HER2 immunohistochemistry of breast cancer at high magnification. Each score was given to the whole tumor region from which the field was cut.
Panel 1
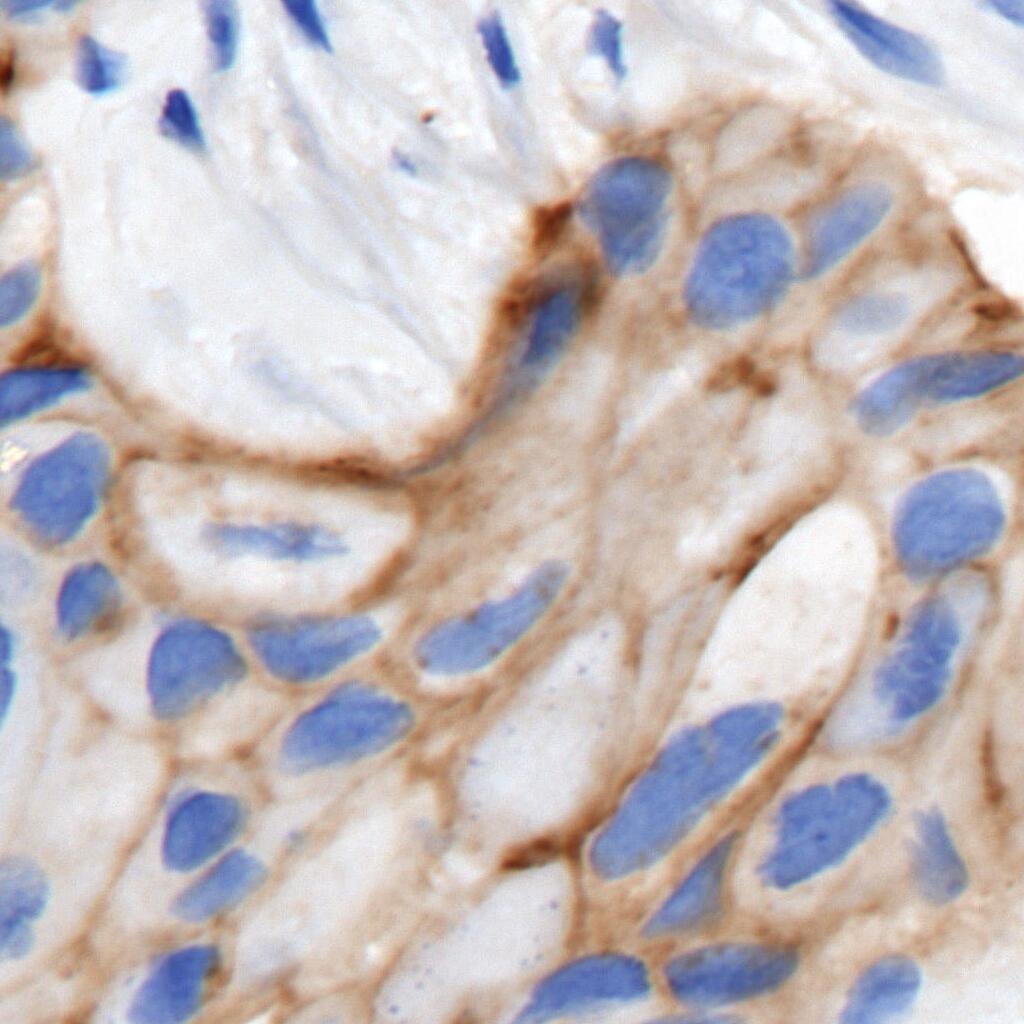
HER2 score of the region: 2+
Interpretation: equivocal
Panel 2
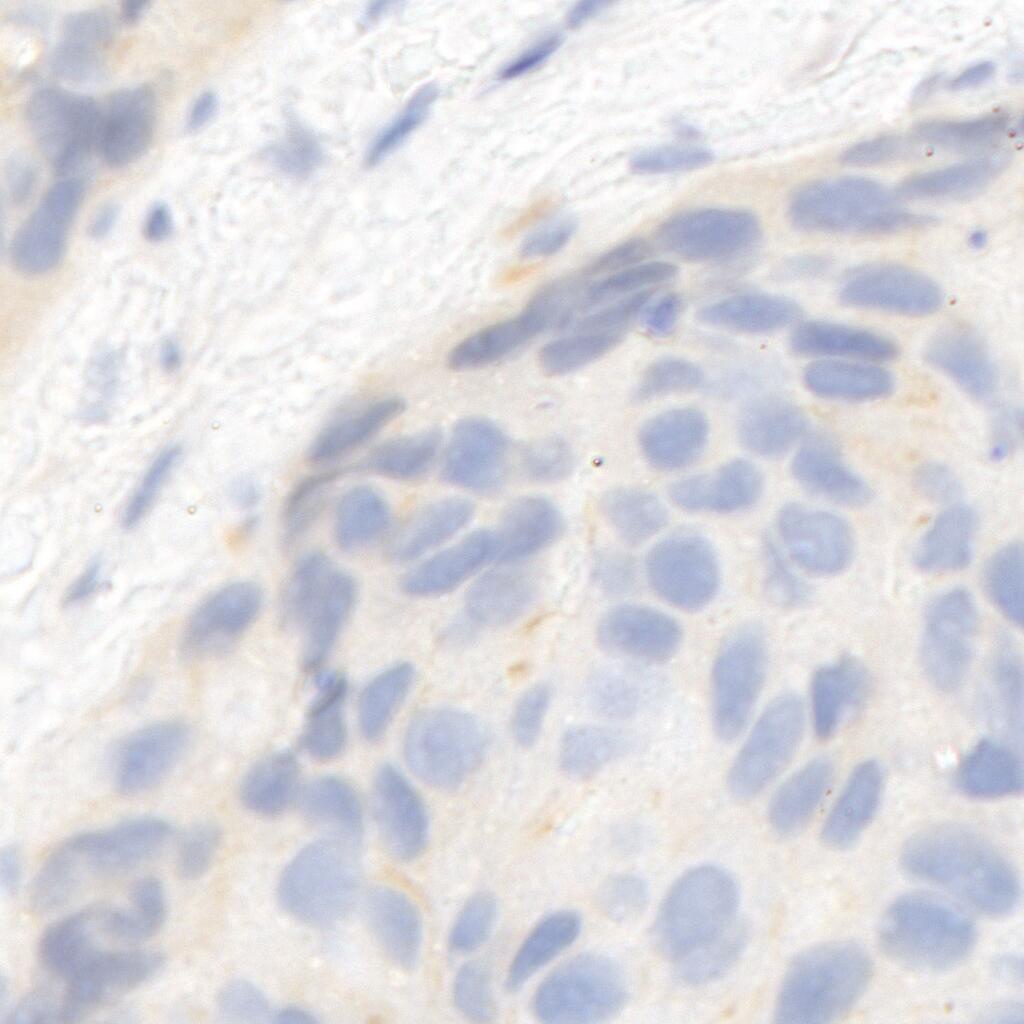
IHC score of the tumor region: 0
Interpretation: negative
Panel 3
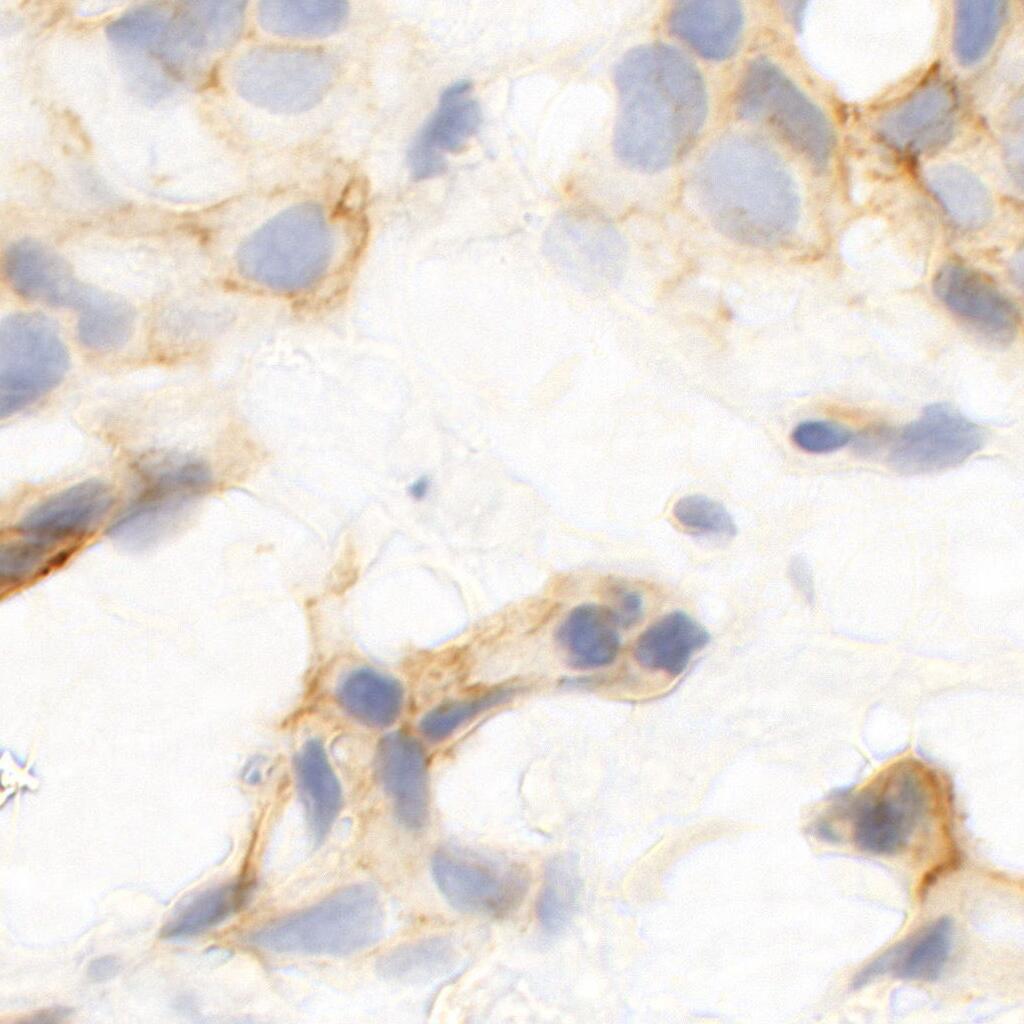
IHC score of the tumor region: 1+
Interpretation: negative
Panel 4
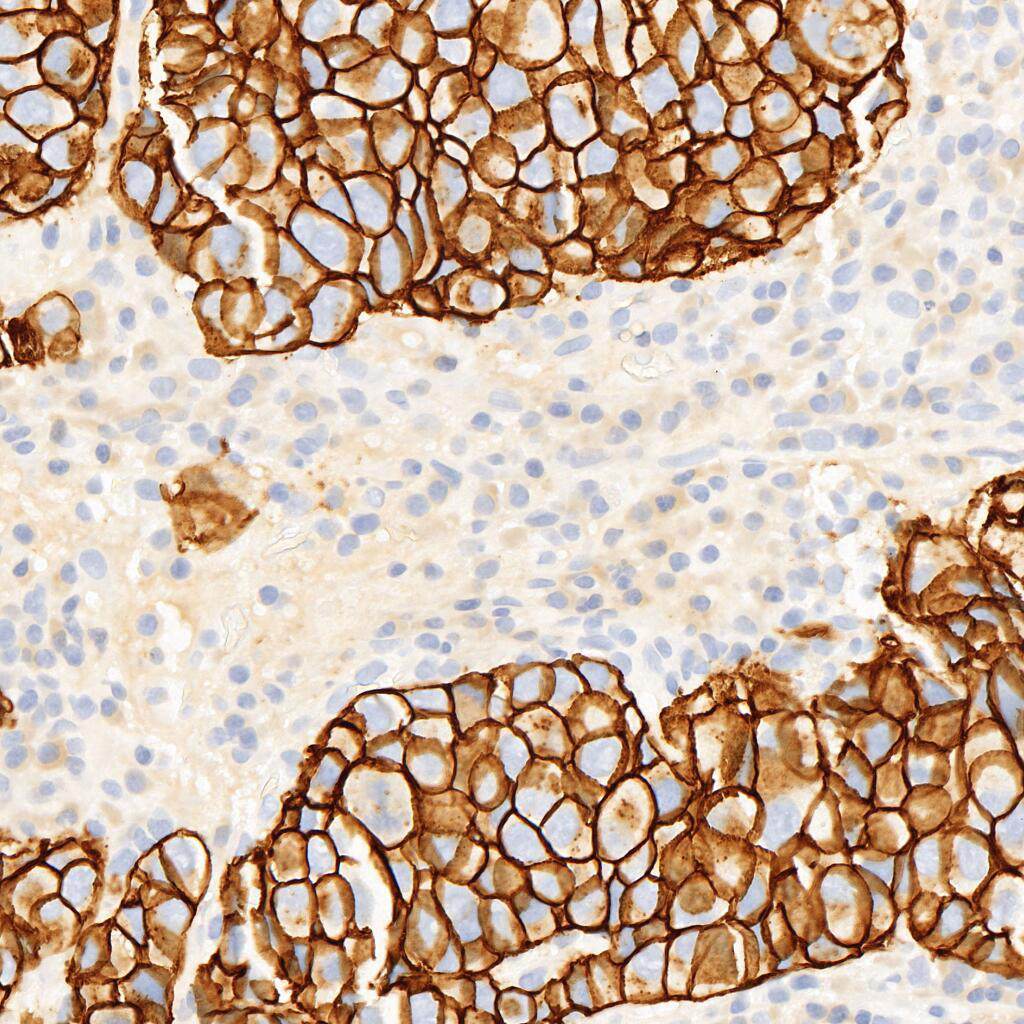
Region's HER2 IHC score: 3+
Interpretation: positive